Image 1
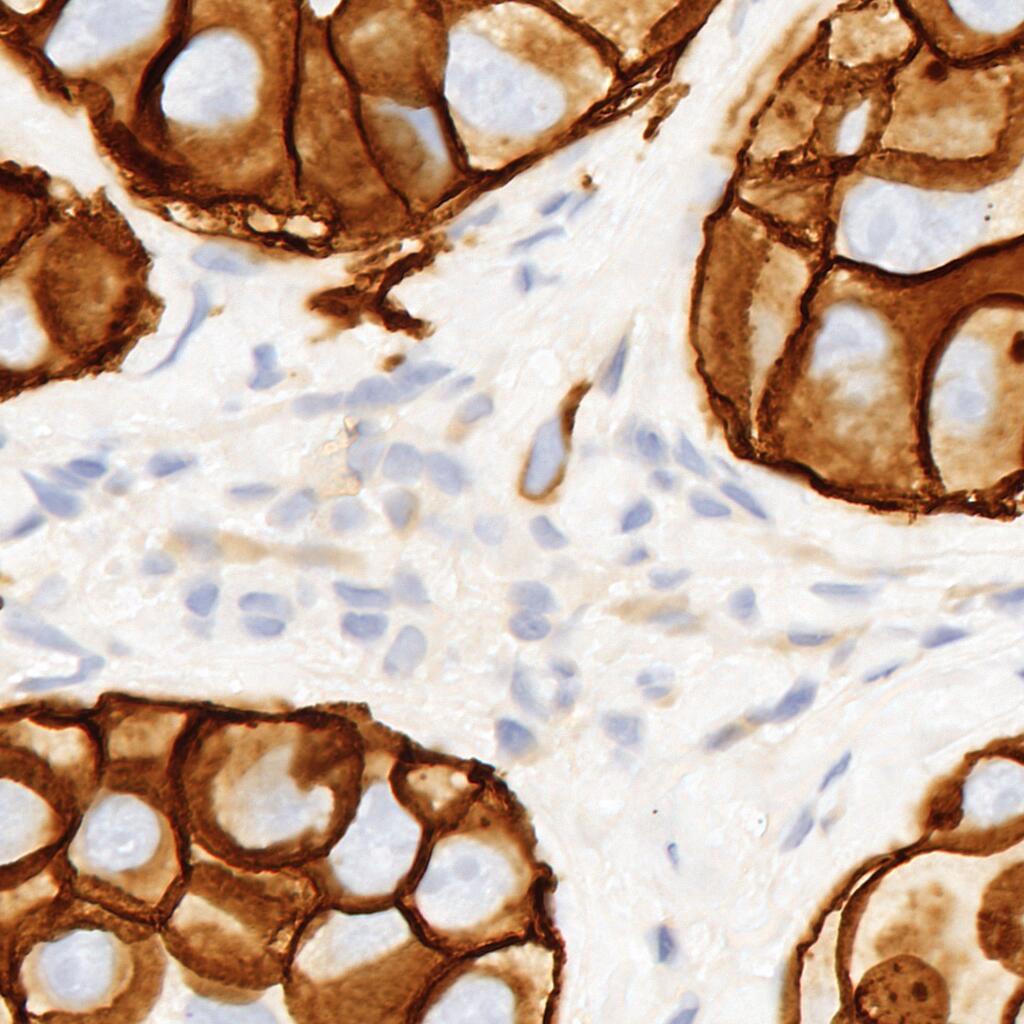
HER2 immunohistochemistry of breast cancer at high magnification.
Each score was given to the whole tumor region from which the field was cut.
{"region_her2_score": "3+", "interpretation": "positive"}
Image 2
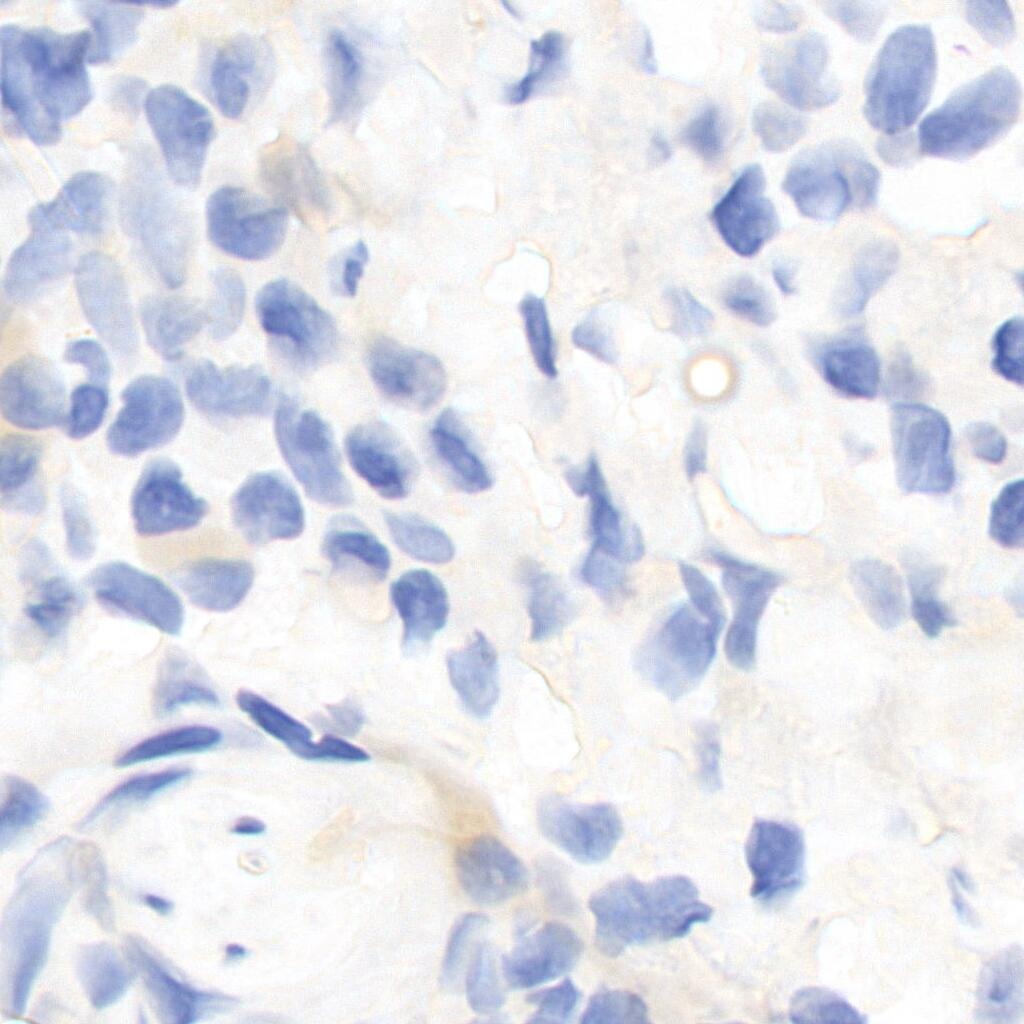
{"region_her2_ihc_score": "0", "interpretation": "negative"}